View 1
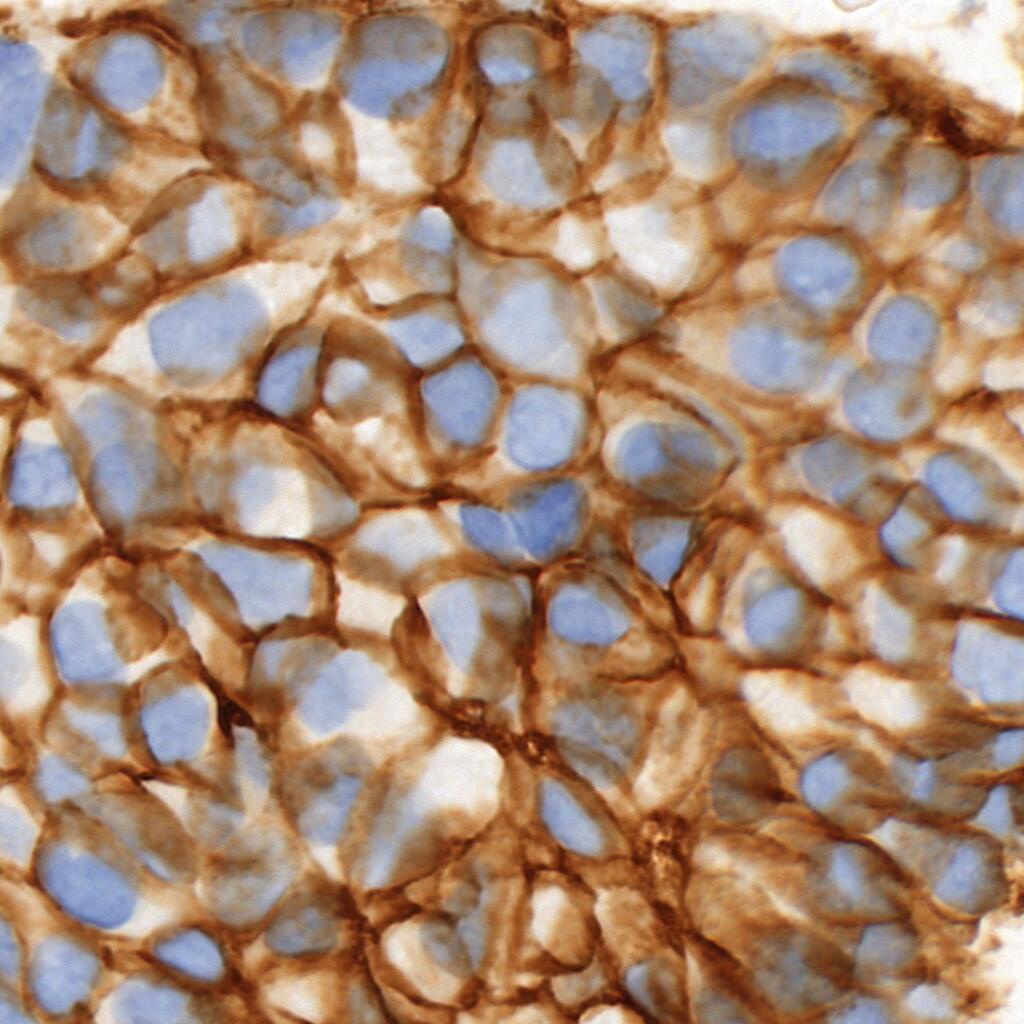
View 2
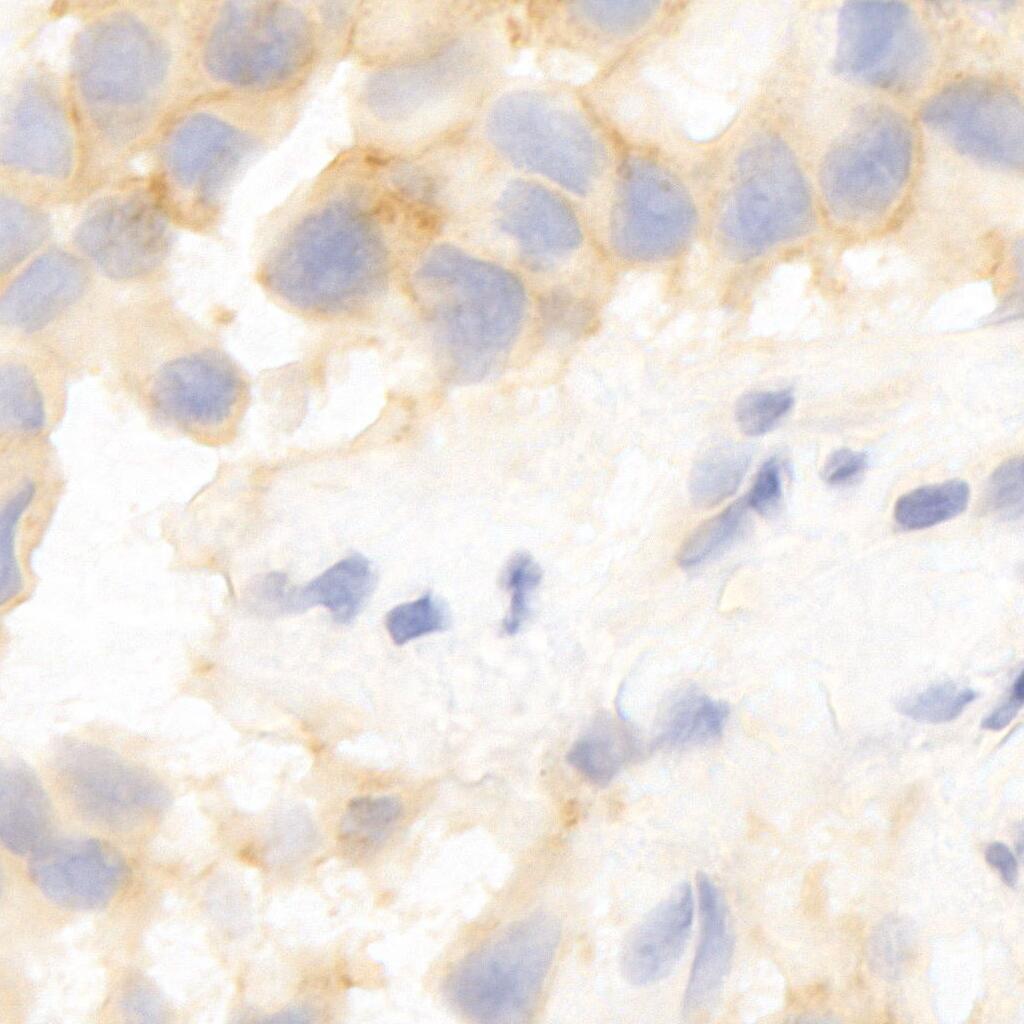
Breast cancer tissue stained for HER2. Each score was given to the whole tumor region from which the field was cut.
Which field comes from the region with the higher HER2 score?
The region of View 1 (3+) scores higher than the region of View 2 (1+).
View 1: positive.
View 2: negative.